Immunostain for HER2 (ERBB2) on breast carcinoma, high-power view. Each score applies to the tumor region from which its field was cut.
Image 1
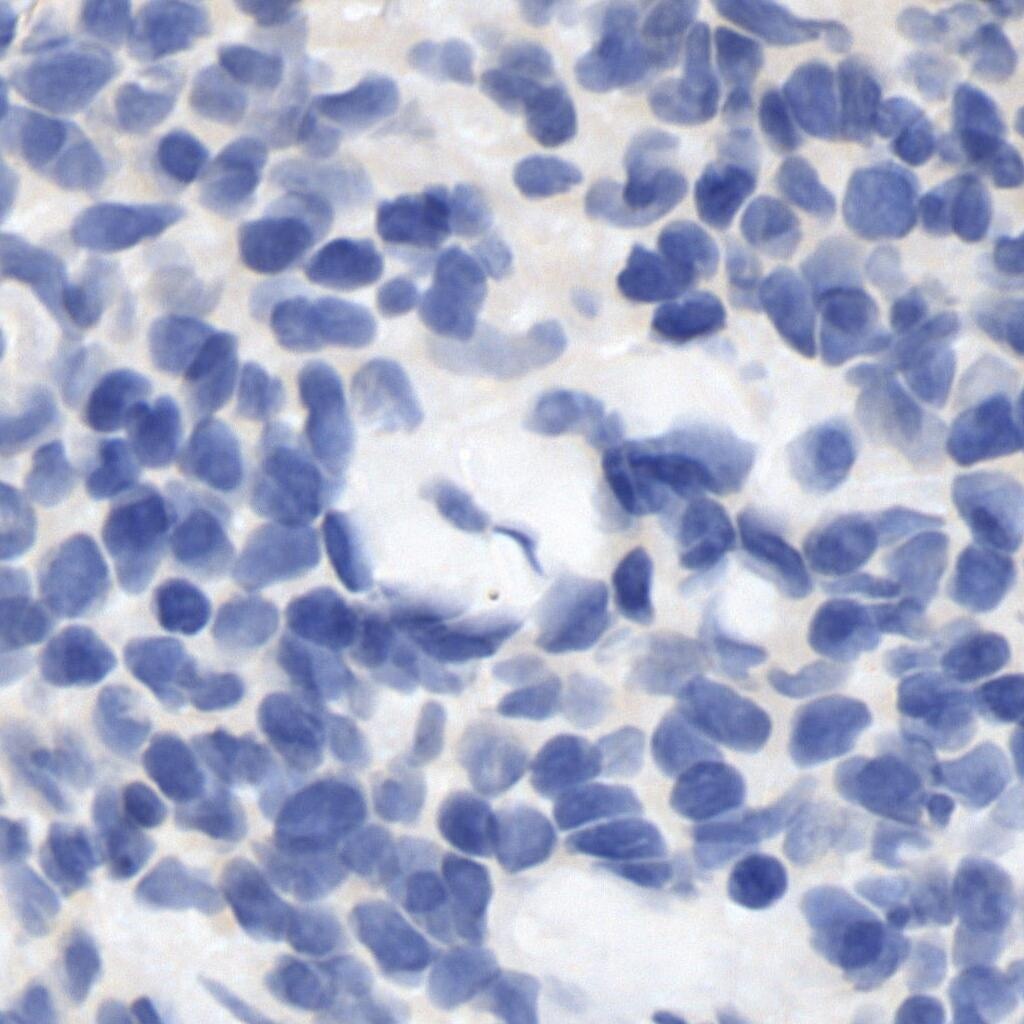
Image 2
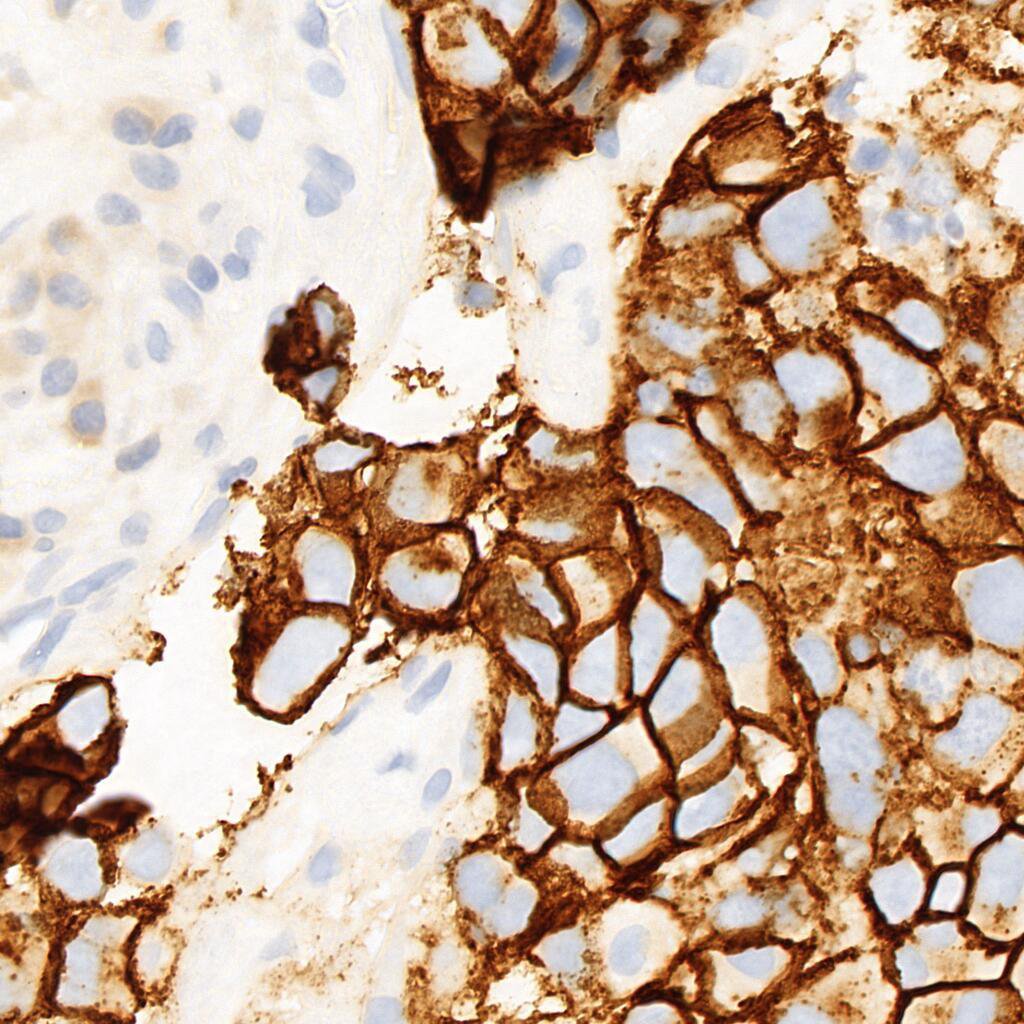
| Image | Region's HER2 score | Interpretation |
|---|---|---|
| 1 | 0 | negative |
| 2 | 3+ | positive |